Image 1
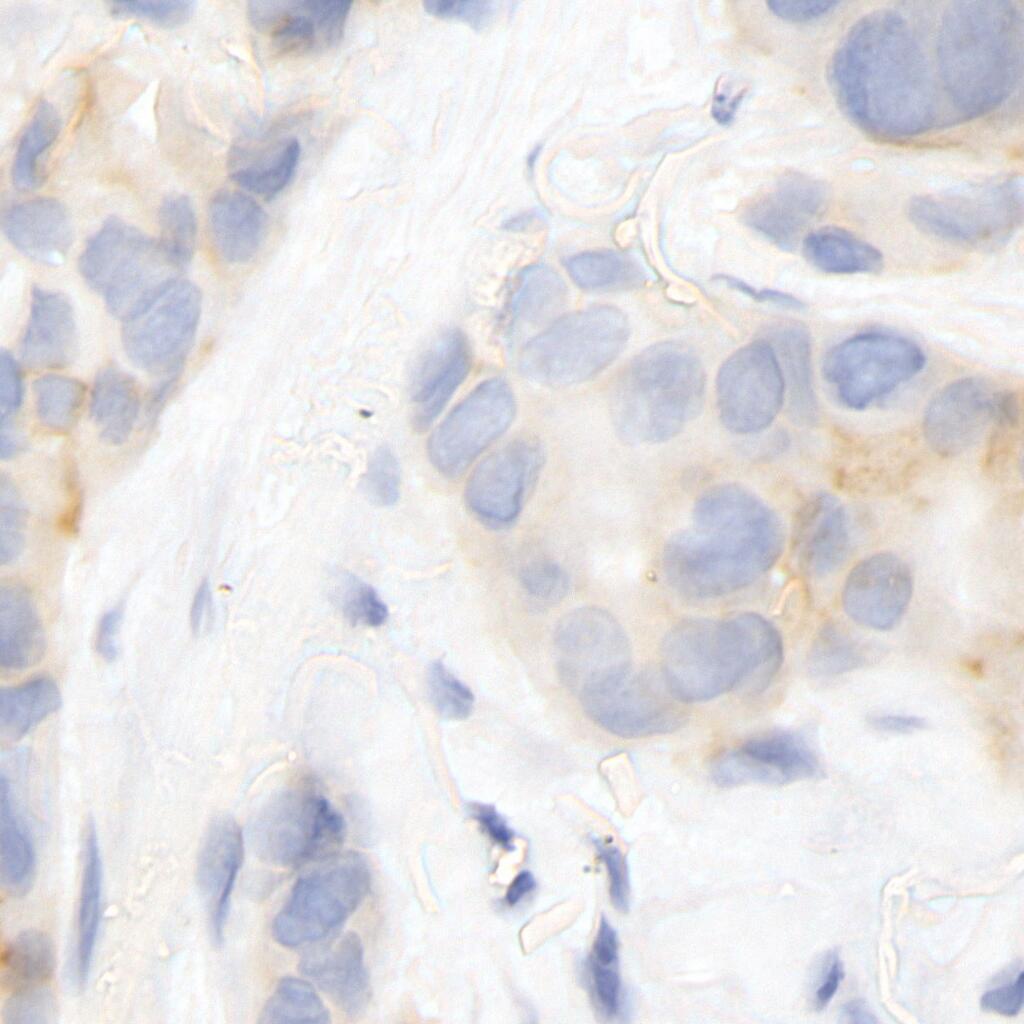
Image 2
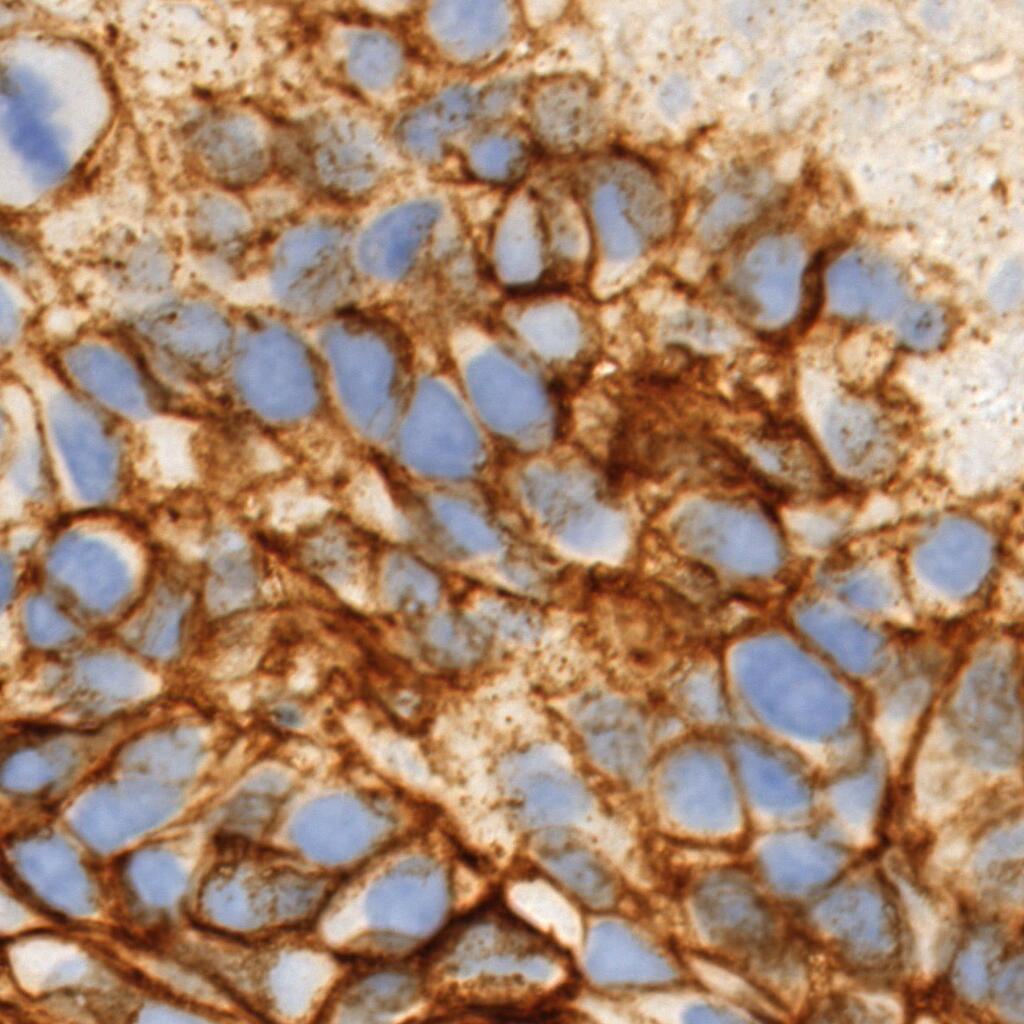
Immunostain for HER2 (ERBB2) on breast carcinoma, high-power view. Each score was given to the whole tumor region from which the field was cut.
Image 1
IHC score of the tumor region: 1+
Interpretation: negative
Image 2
IHC score of the tumor region: 3+
Interpretation: positive